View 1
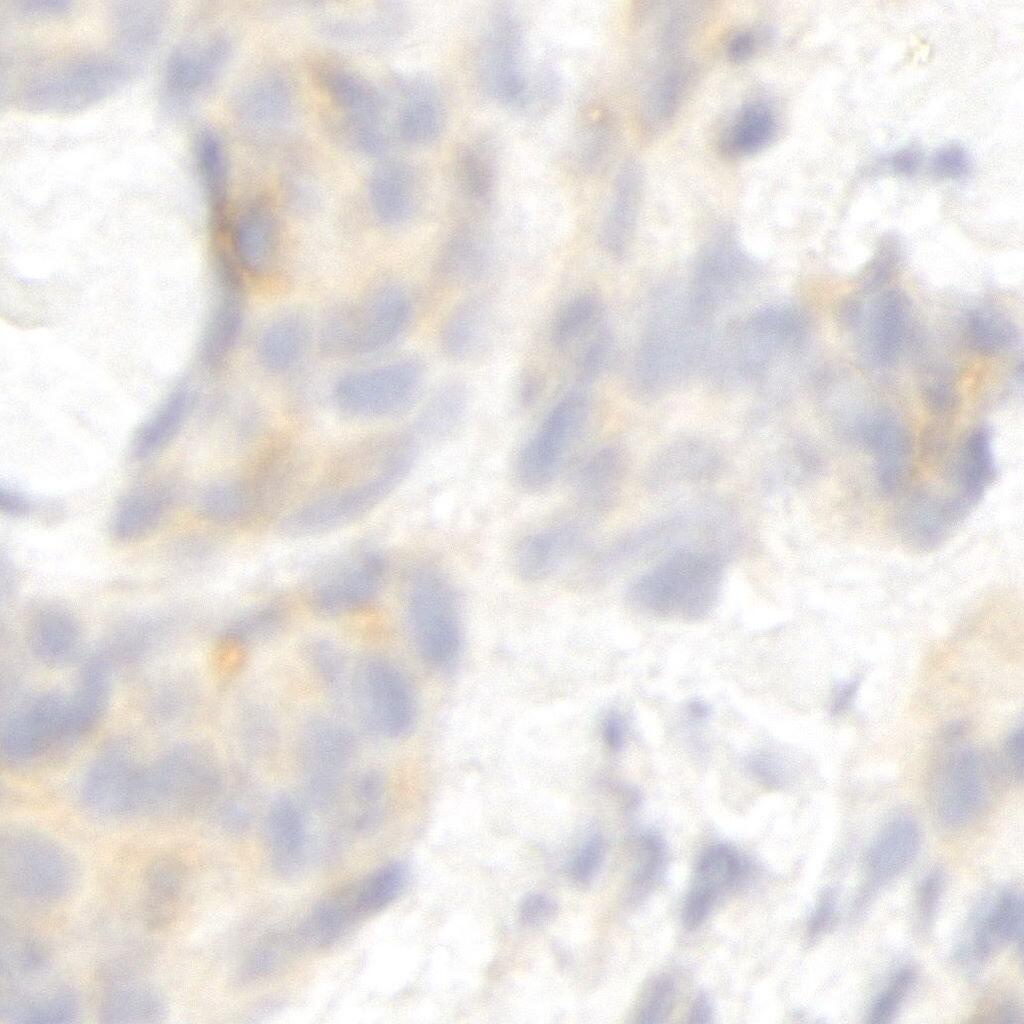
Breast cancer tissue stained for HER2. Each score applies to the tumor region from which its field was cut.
HER2 score of the region: 0
Interpretation: negative
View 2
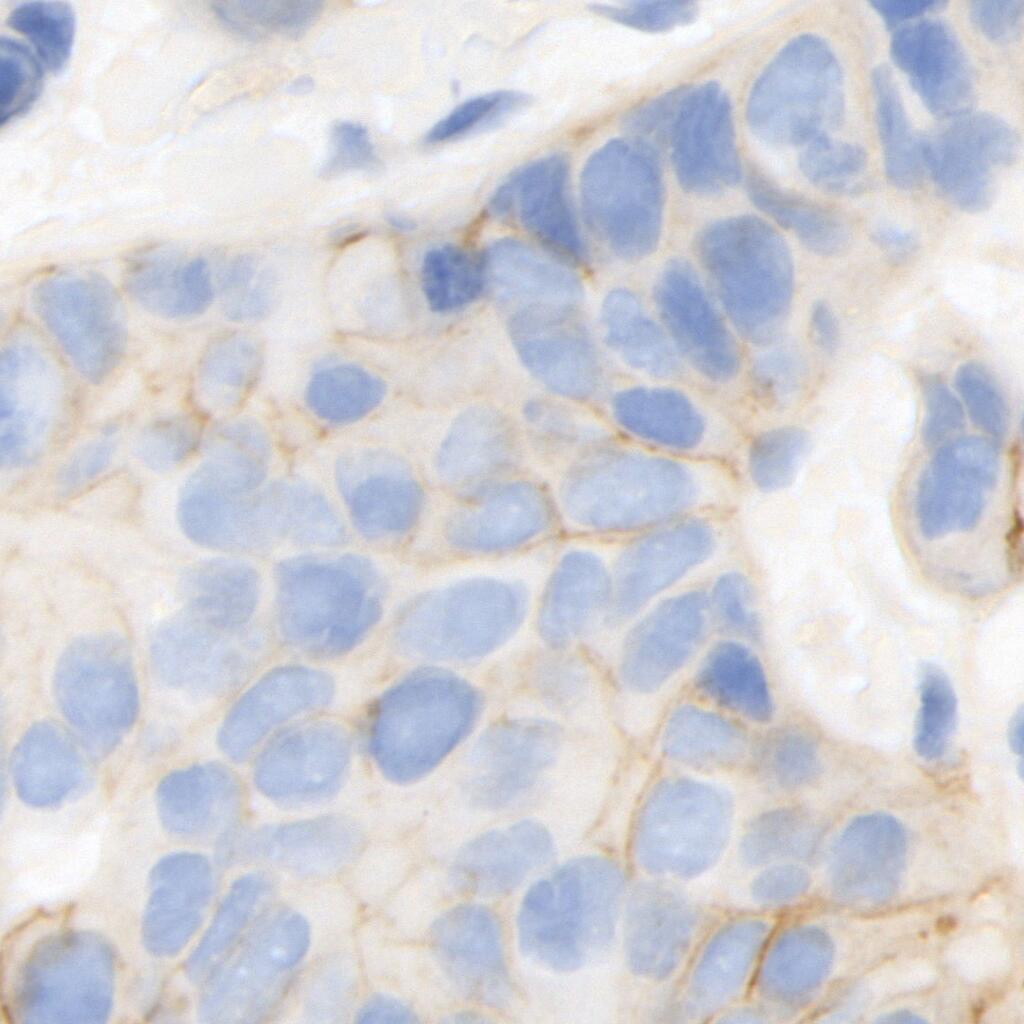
Region's HER2 IHC score: 1+
Interpretation: negative